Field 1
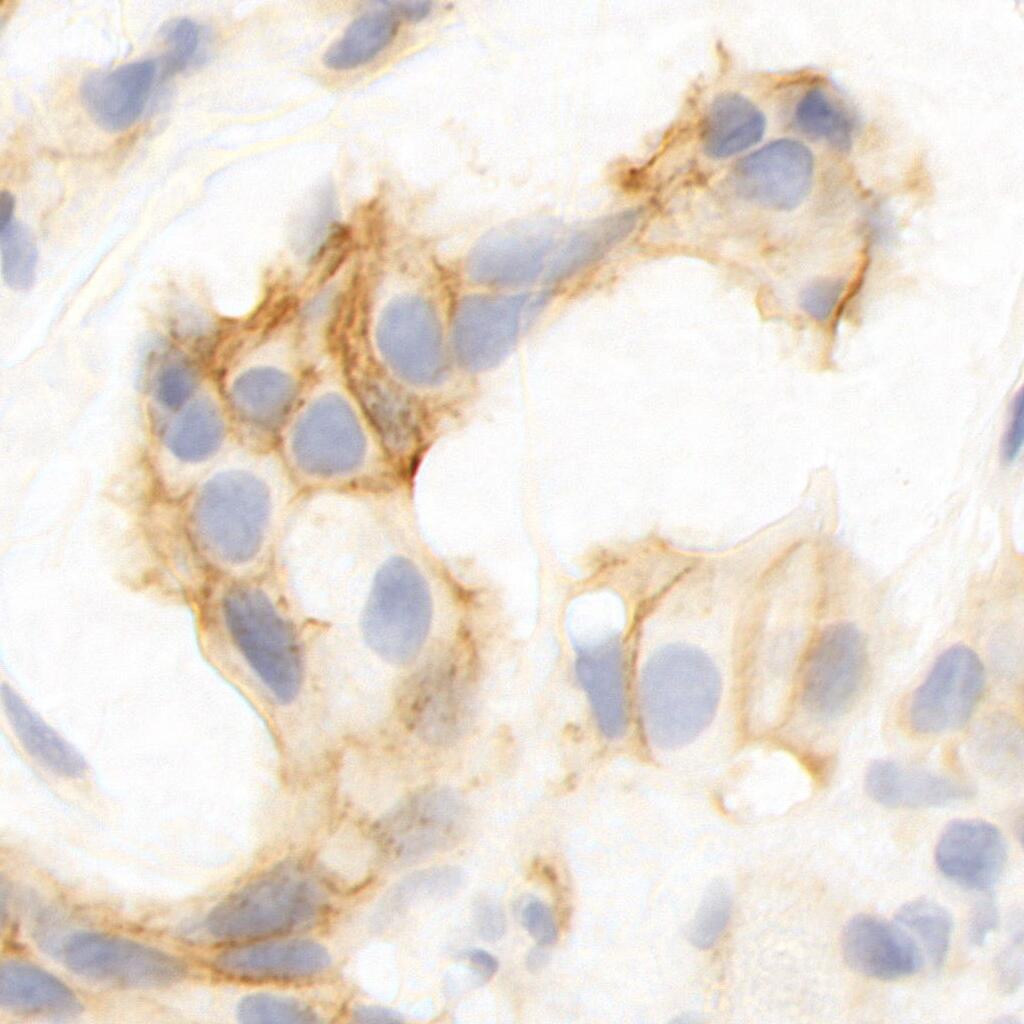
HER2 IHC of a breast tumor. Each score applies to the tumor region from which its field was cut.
The region scores 1+, which is negative.
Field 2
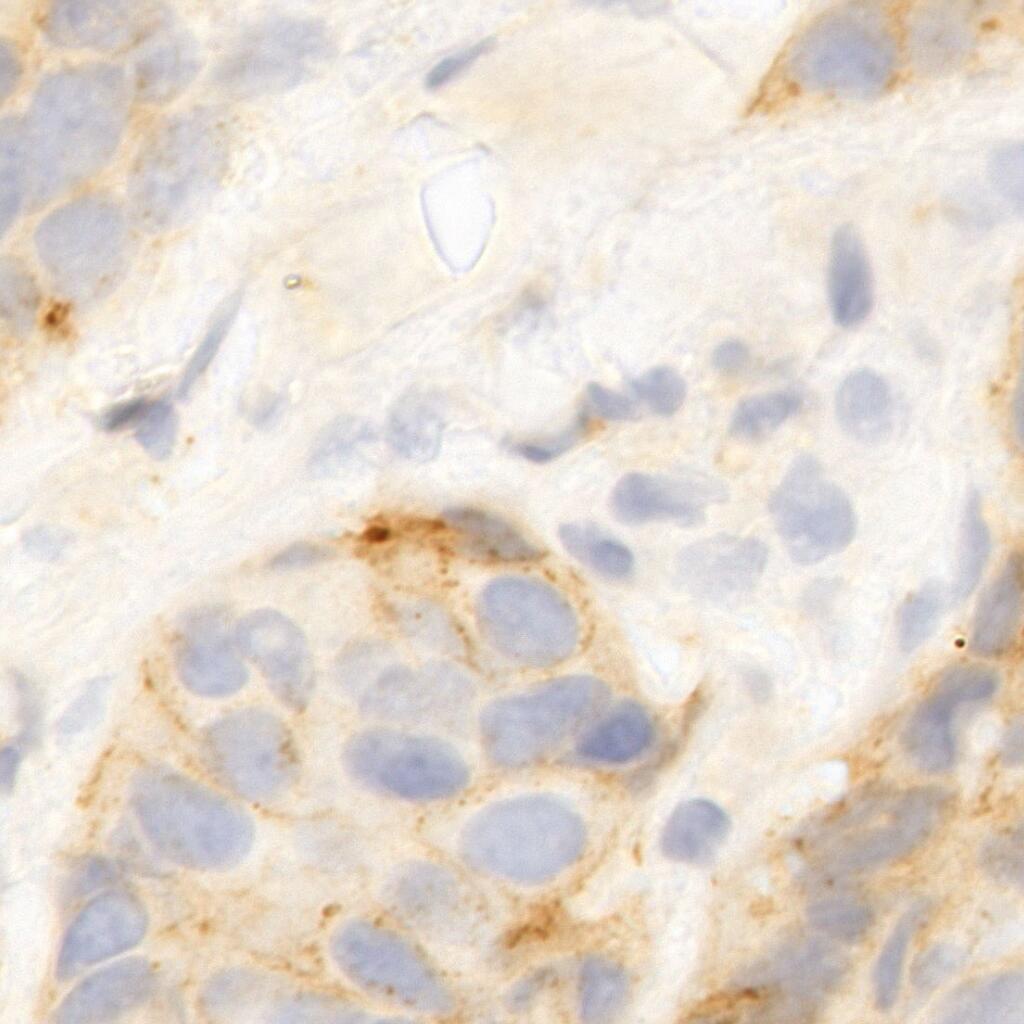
IHC score of the tumor region: 1+, negative. This score means faint or weak, incomplete membrane staining.